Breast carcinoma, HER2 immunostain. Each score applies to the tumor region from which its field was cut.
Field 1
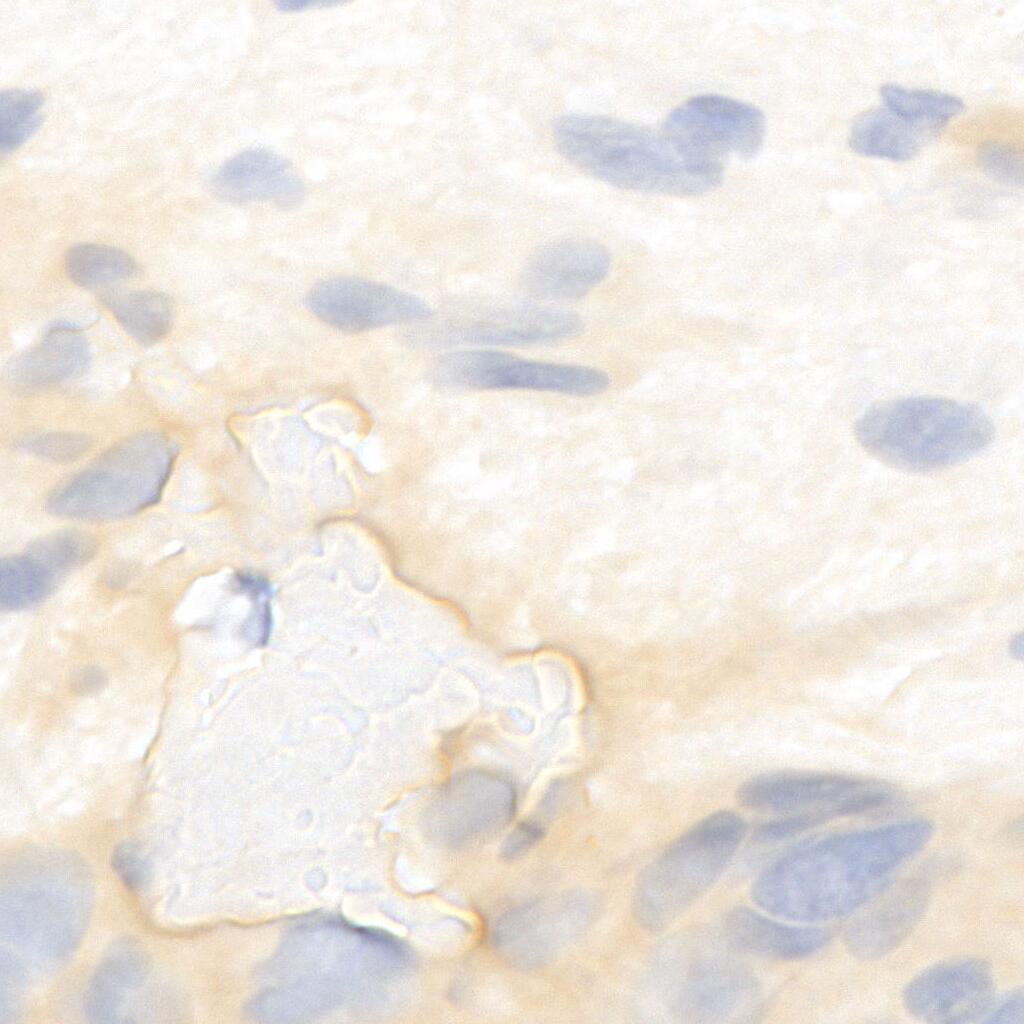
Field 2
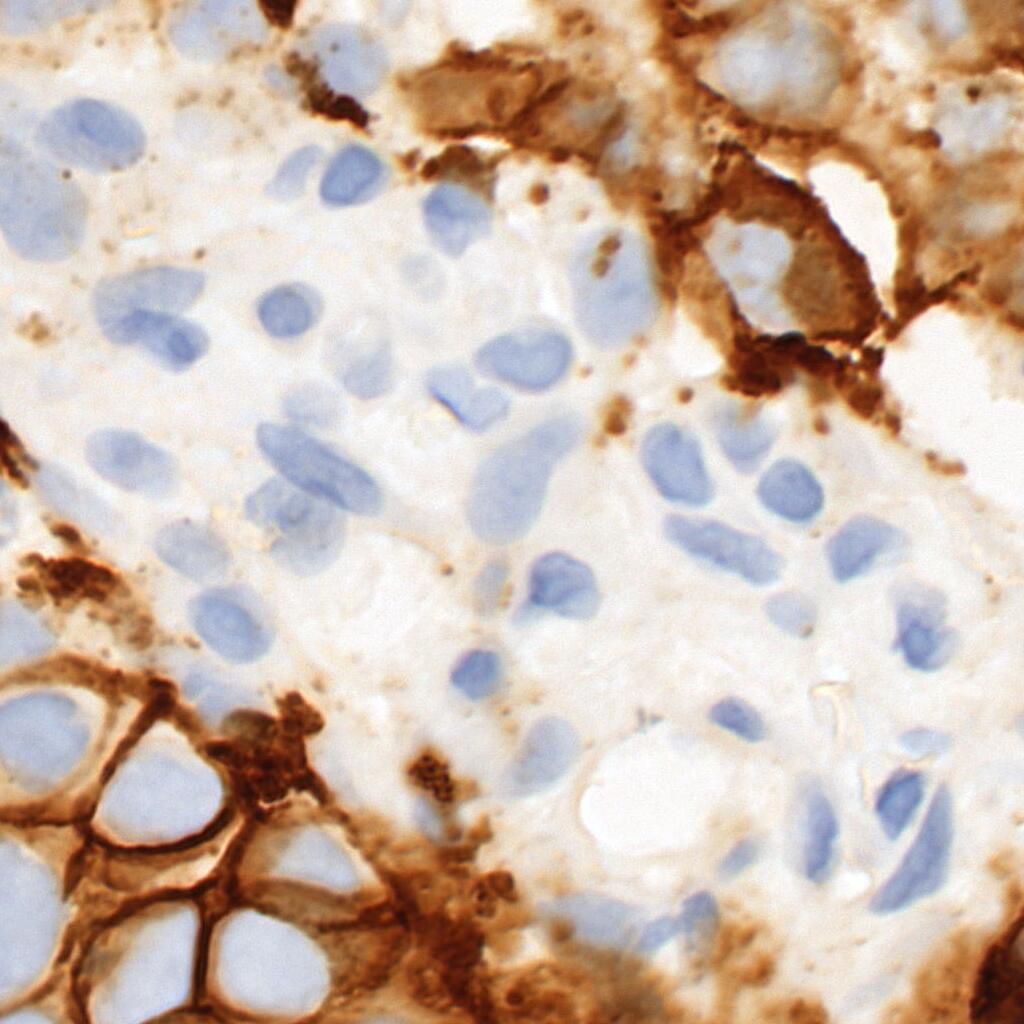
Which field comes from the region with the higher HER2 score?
The region of Field 2 (3+) scores higher than the region of Field 1 (1+).
Field 1: negative.
Field 2: positive.